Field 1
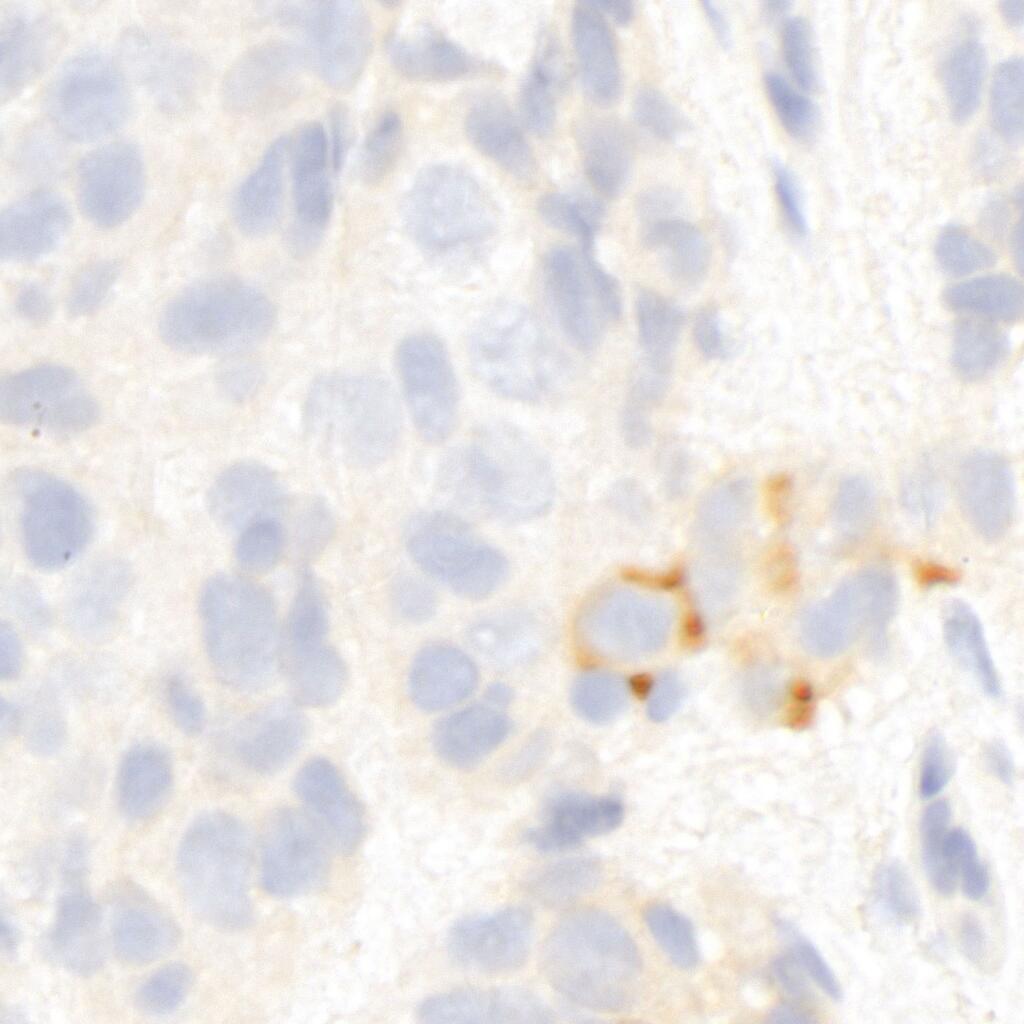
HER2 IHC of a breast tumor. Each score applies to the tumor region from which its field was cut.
{"region_her2_score": "0", "interpretation": "negative"}
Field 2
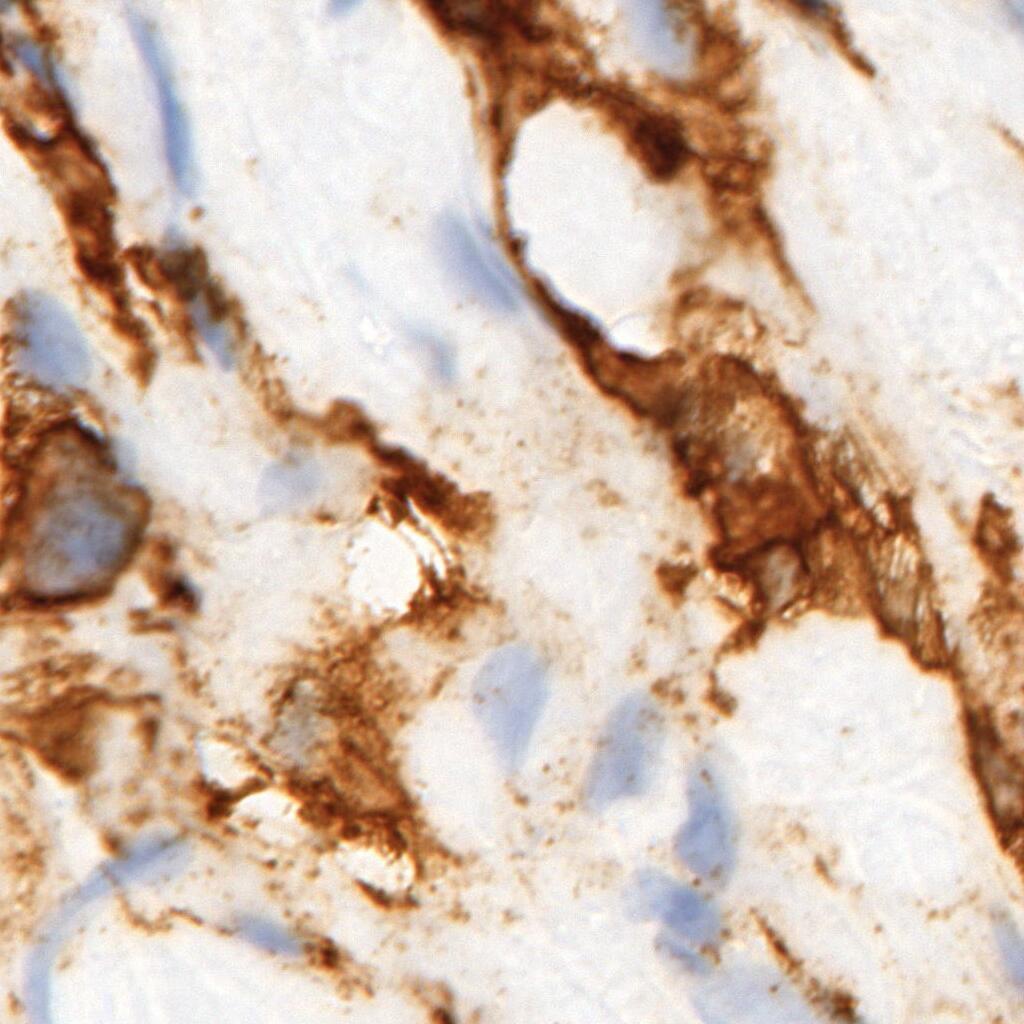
{"region_her2_score": "3+", "interpretation": "positive"}